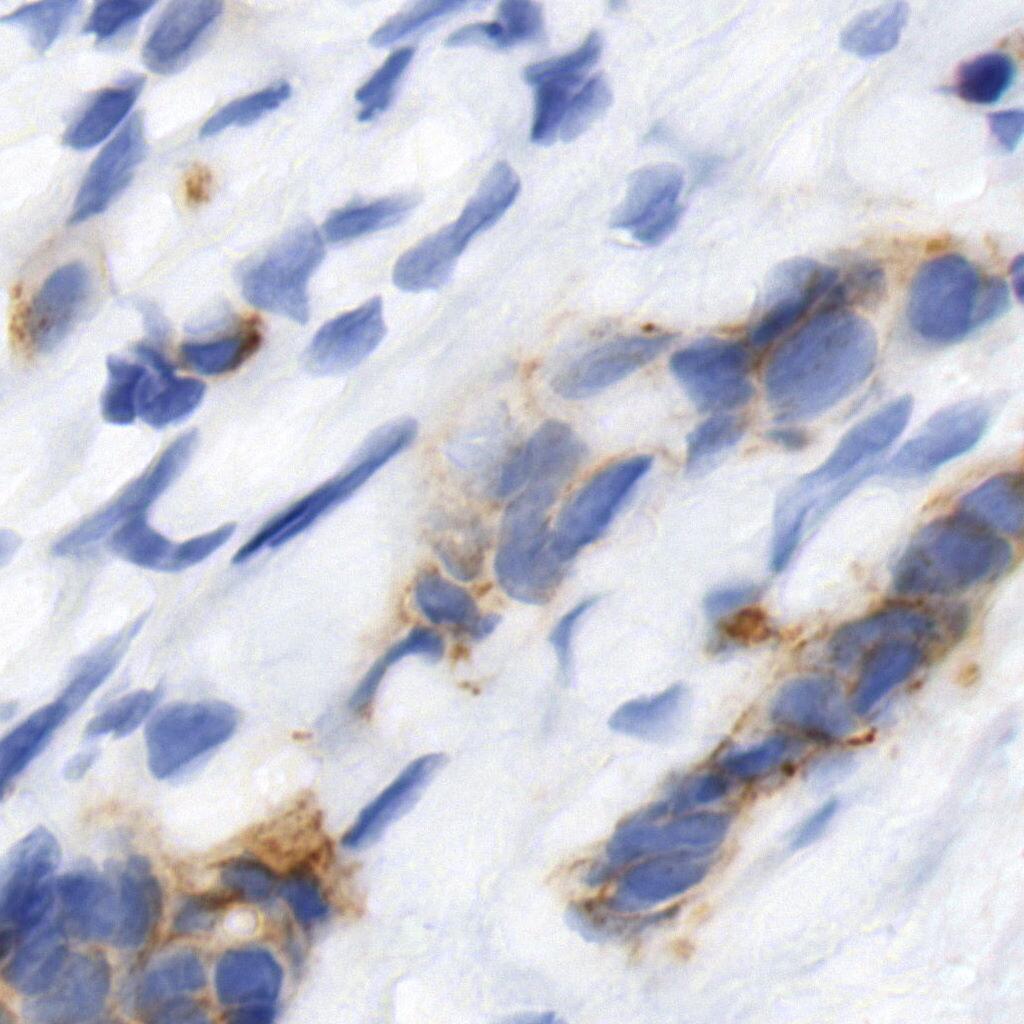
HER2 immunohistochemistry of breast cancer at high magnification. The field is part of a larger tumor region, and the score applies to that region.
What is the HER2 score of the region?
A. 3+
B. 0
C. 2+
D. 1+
D. 1+